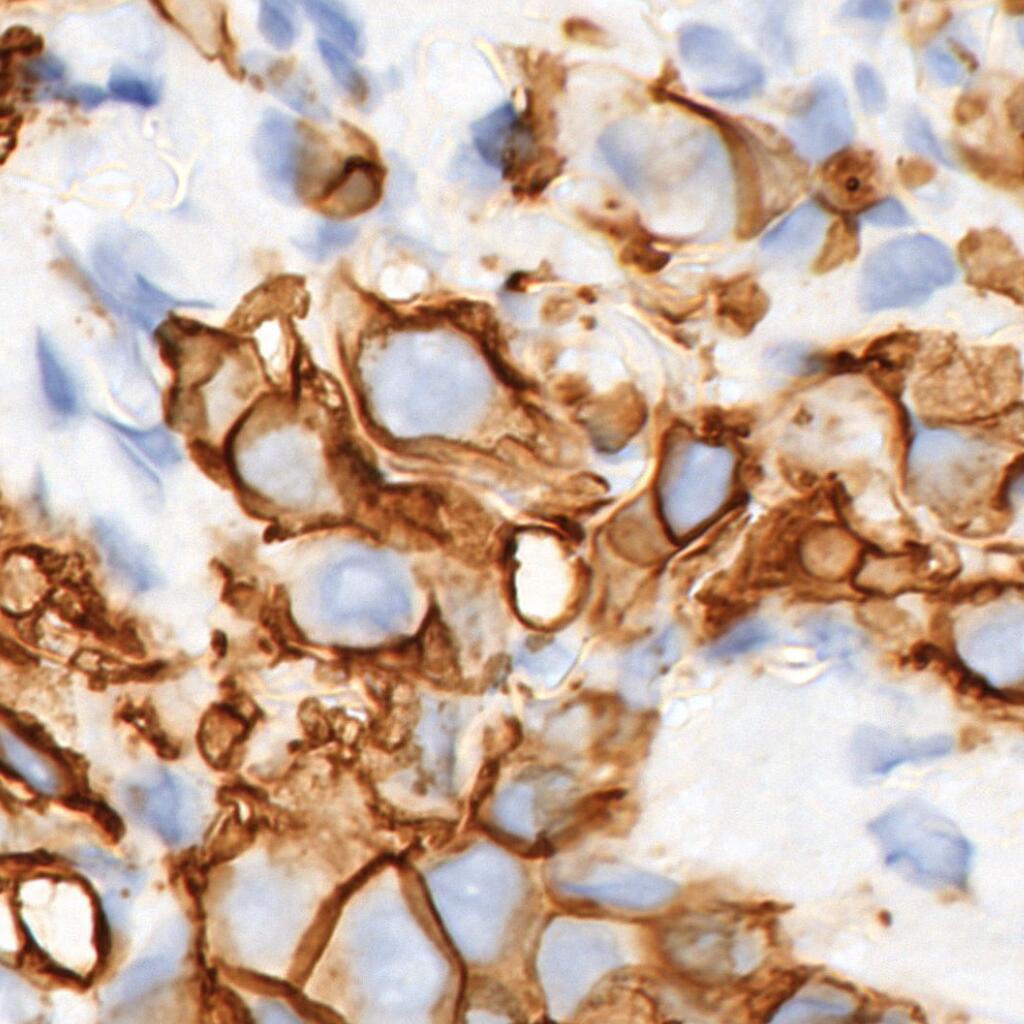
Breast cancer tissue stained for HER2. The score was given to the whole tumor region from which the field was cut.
IHC score of the tumor region: 3+
Interpretation: positive